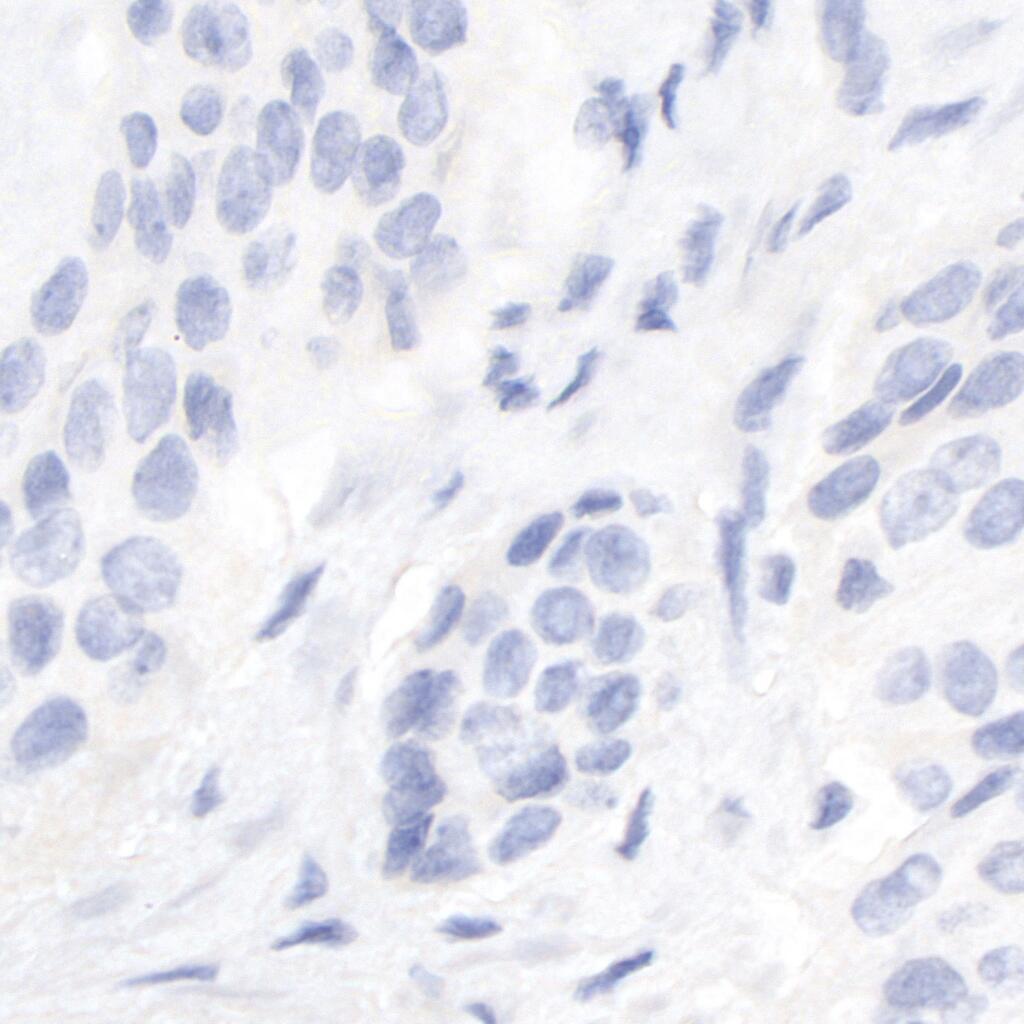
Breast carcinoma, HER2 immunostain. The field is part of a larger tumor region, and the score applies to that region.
IHC score of the tumor region: 0 (negative).